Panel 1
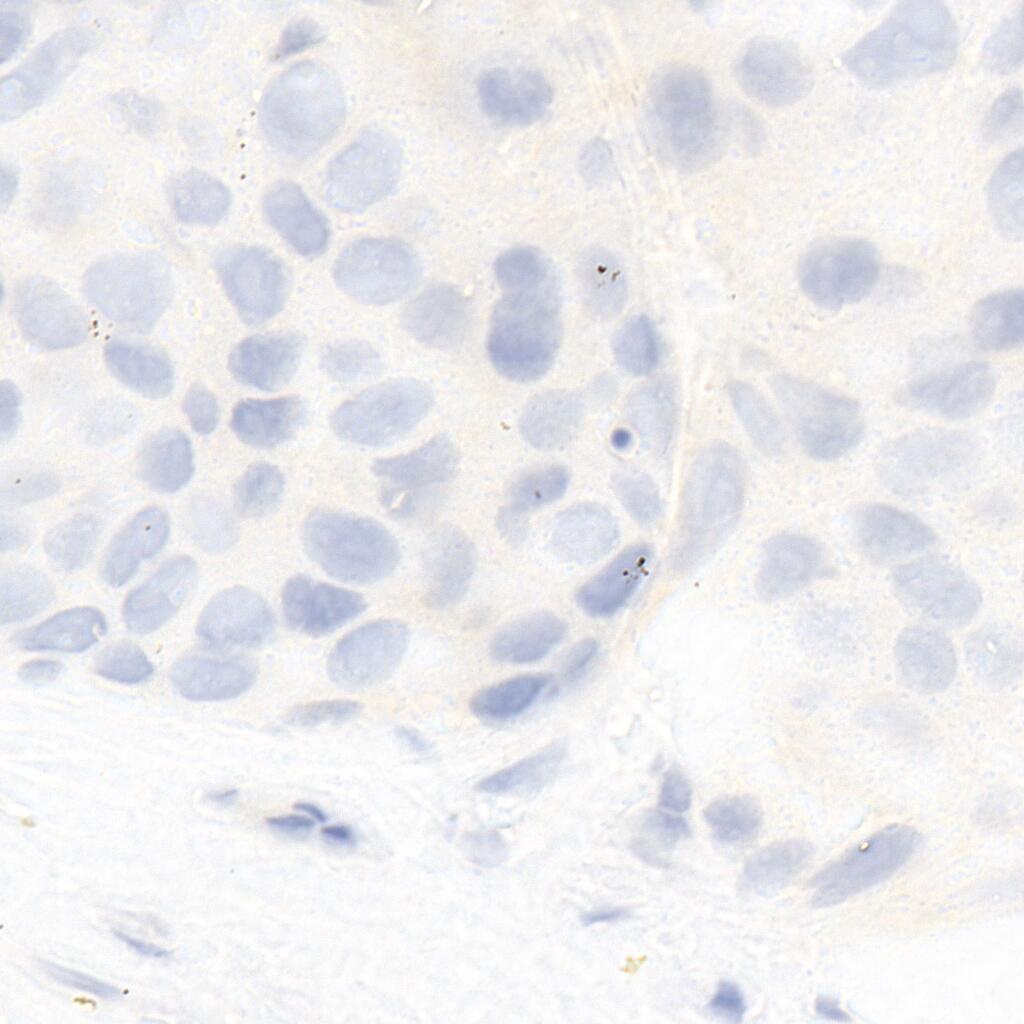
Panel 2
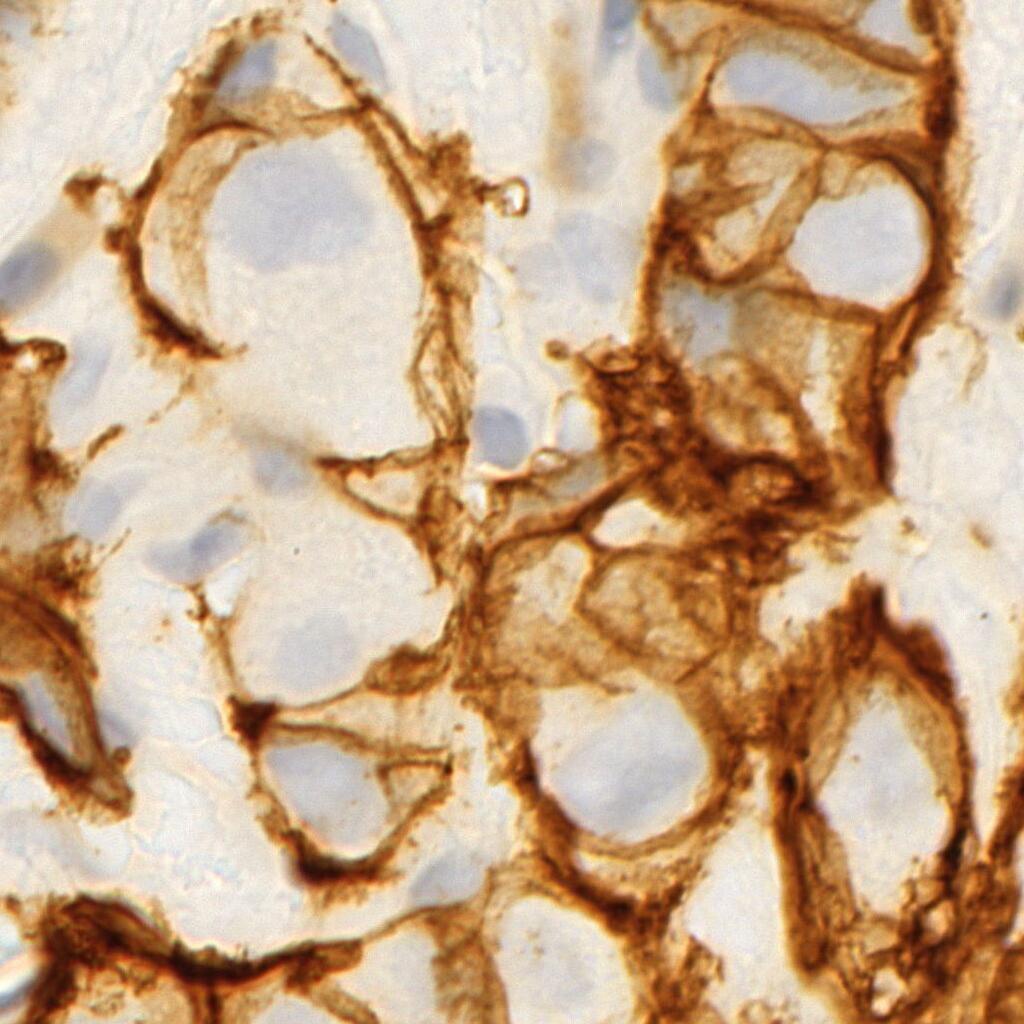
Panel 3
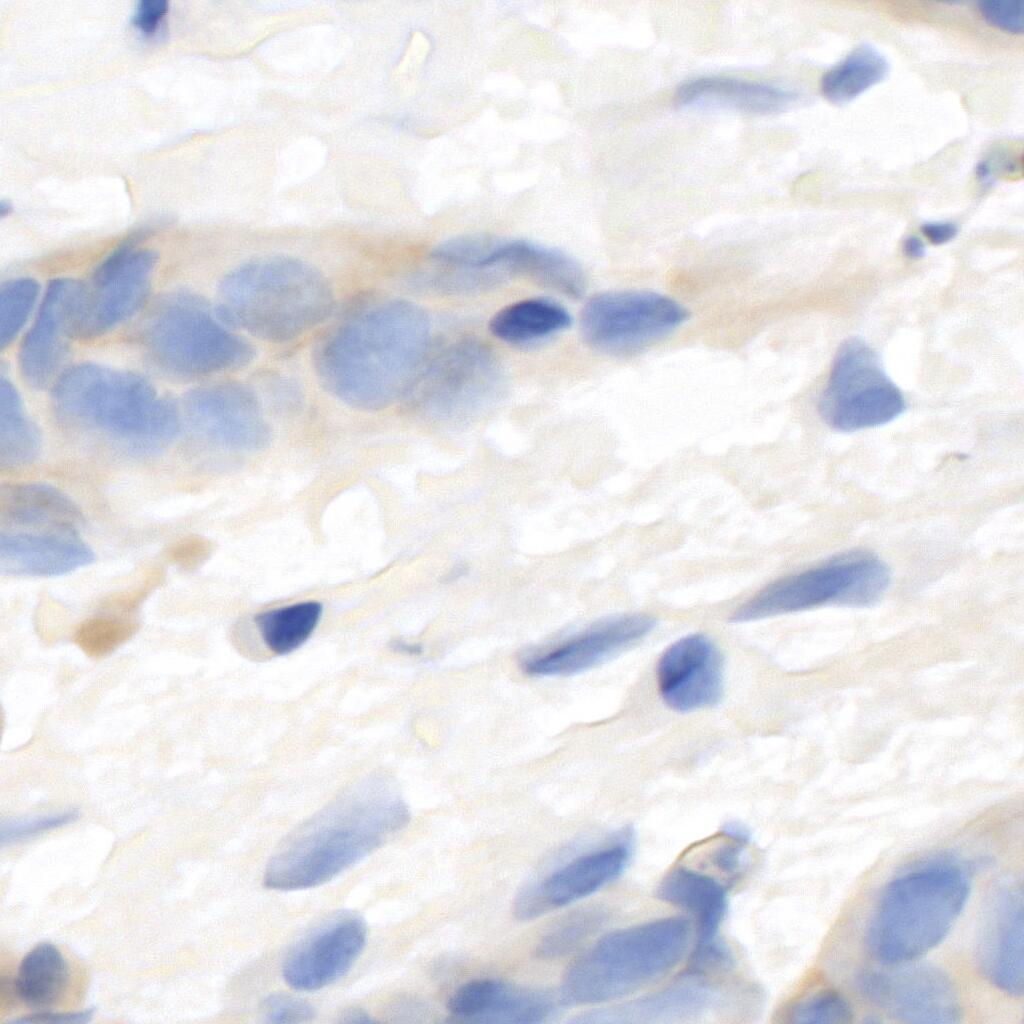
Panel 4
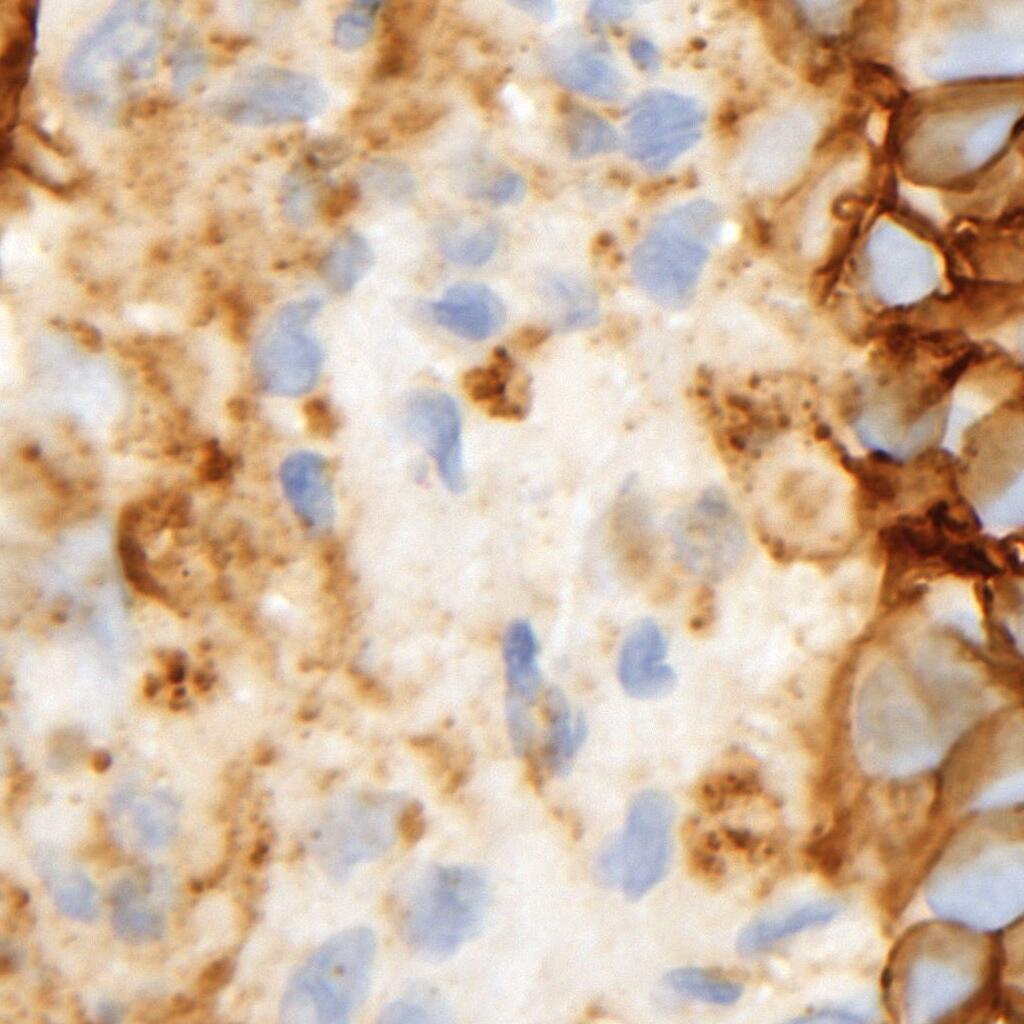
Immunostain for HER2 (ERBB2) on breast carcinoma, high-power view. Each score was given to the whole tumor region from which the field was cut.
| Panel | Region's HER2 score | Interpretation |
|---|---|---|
| 1 | 0 | negative |
| 2 | 3+ | positive |
| 3 | 1+ | negative |
| 4 | 3+ | positive |